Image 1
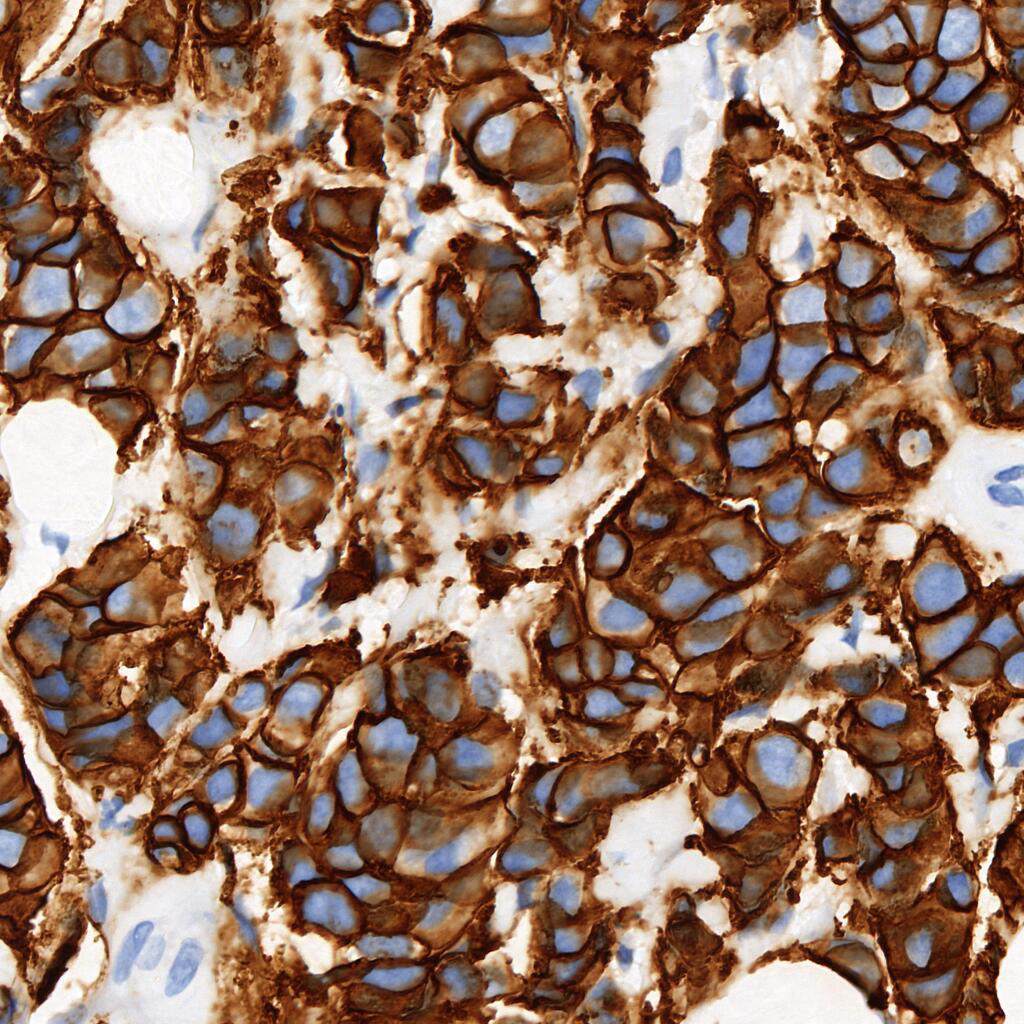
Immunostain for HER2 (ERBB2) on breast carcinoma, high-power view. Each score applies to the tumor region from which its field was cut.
HER2 score of the region: 3+
Interpretation: positive
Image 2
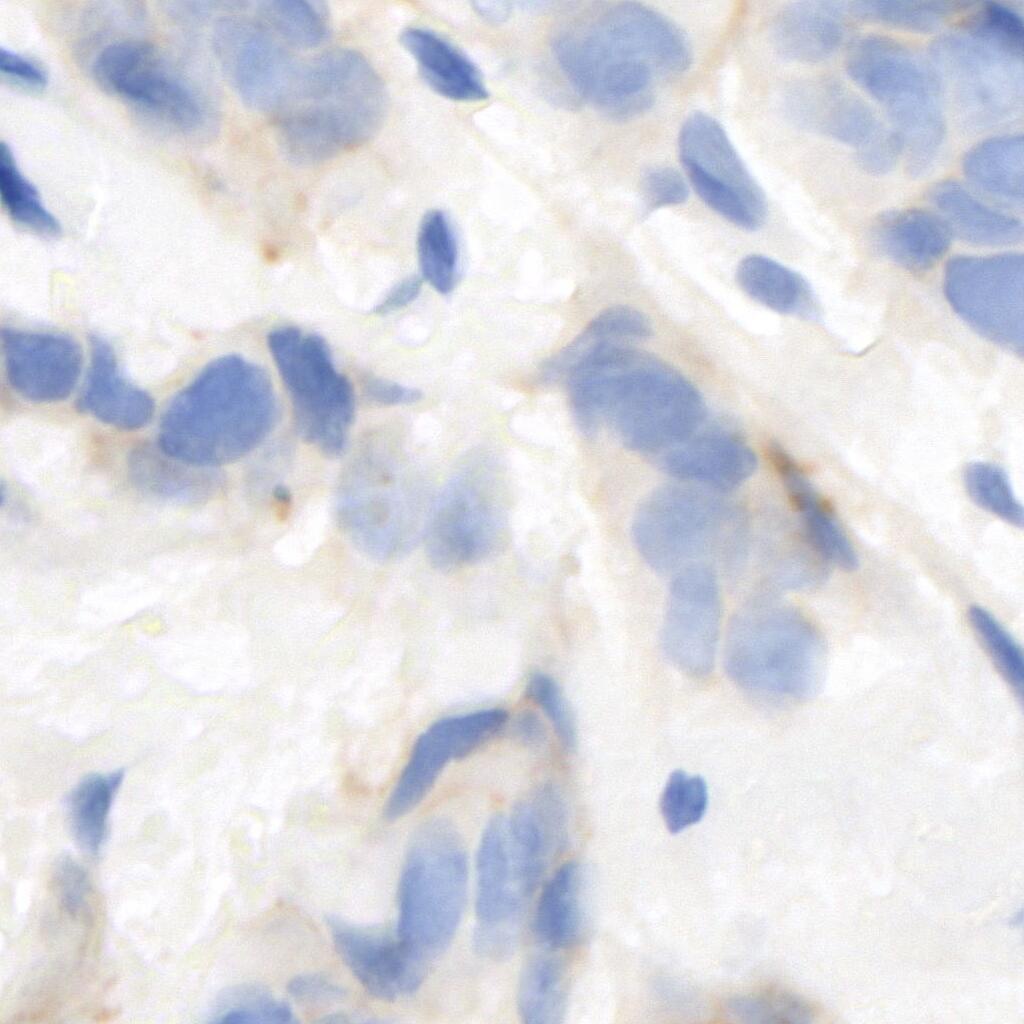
HER2 score of the region: 1+
Interpretation: negative
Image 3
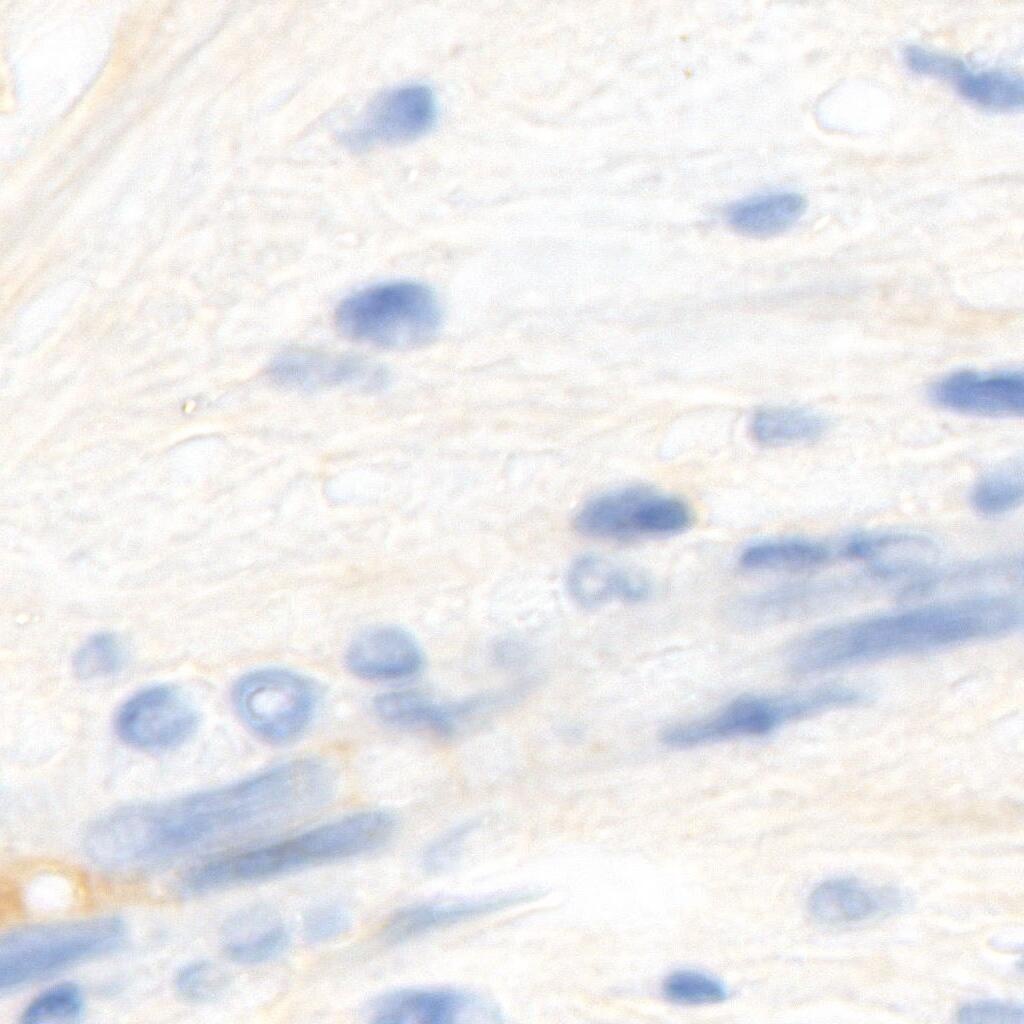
HER2 score of the region: 0
Interpretation: negative